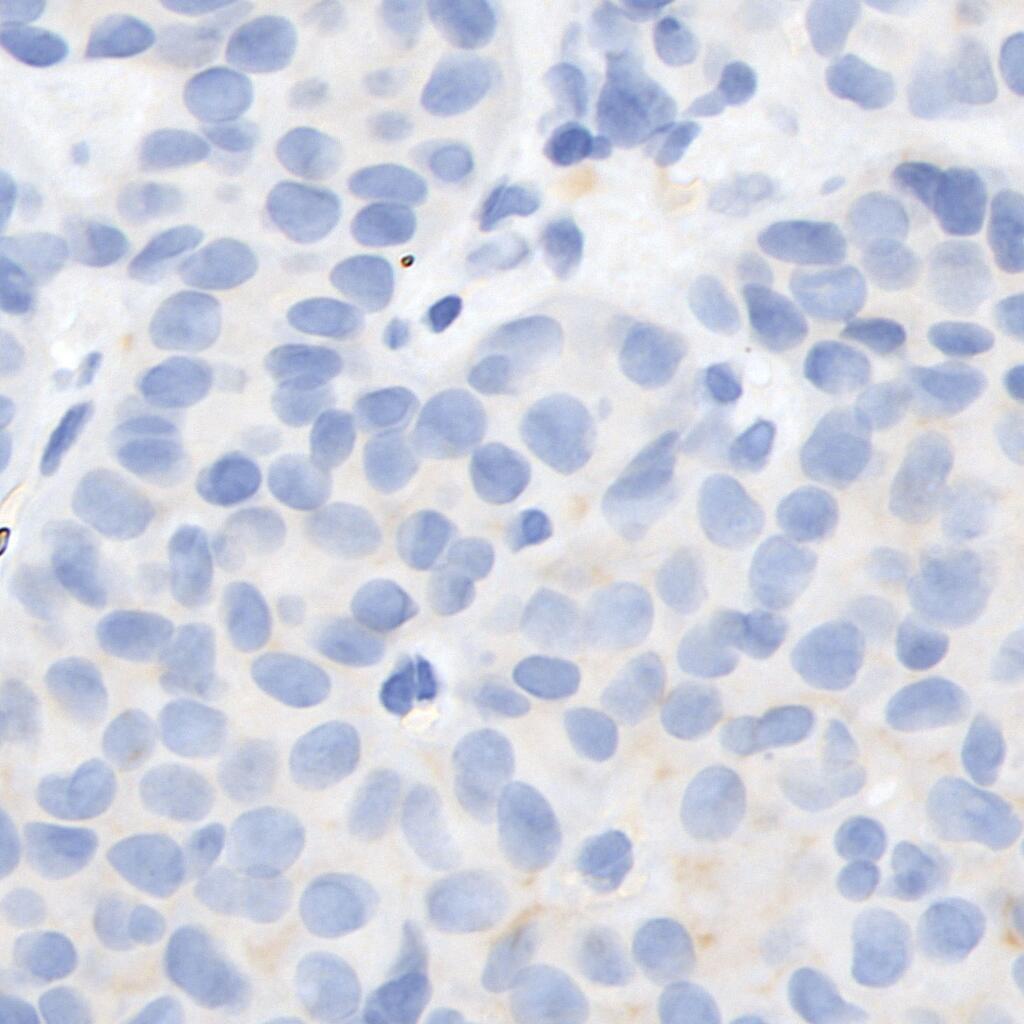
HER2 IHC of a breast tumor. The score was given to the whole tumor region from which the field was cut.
HER2 score of the region: 0, negative. One field does not decide a patient's score, which is read over all tumor cells in the specimen.